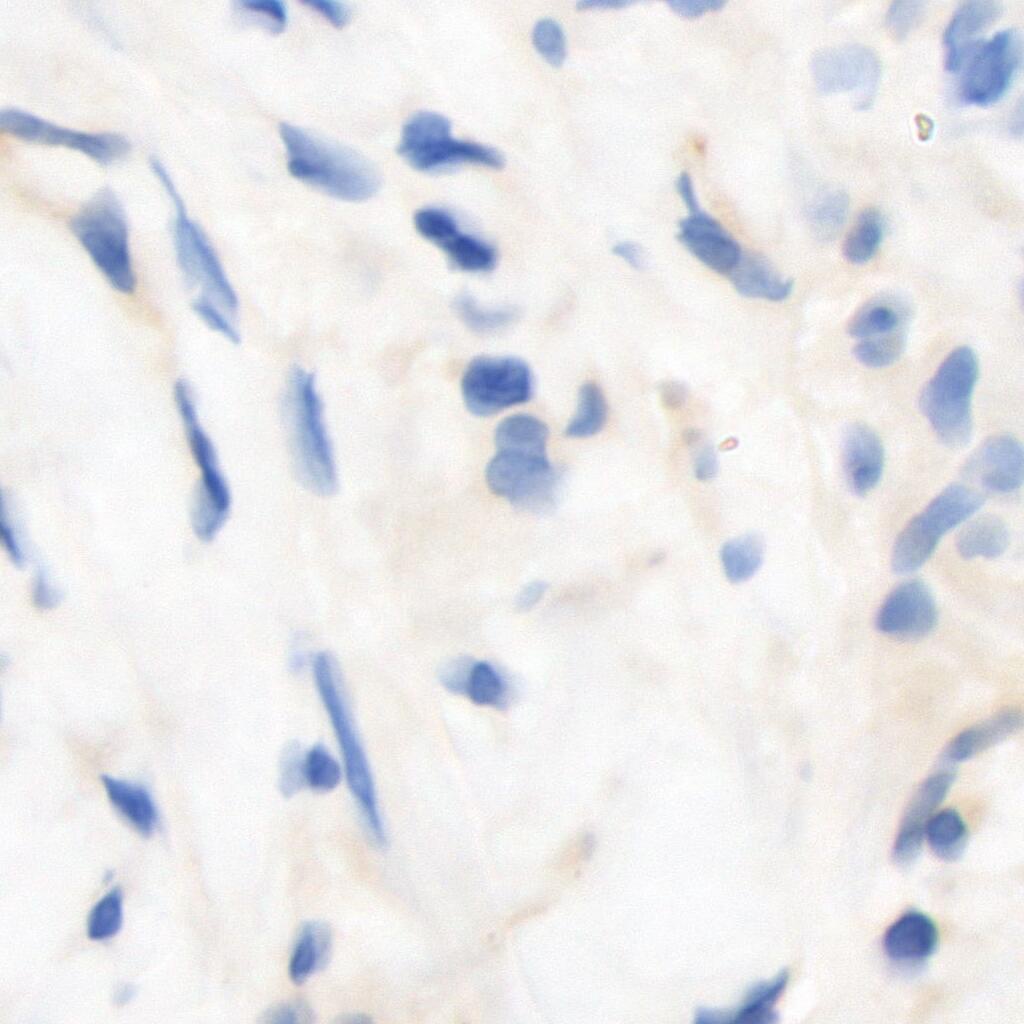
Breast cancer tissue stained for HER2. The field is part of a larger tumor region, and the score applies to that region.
Region's HER2 IHC score: 0 (negative).